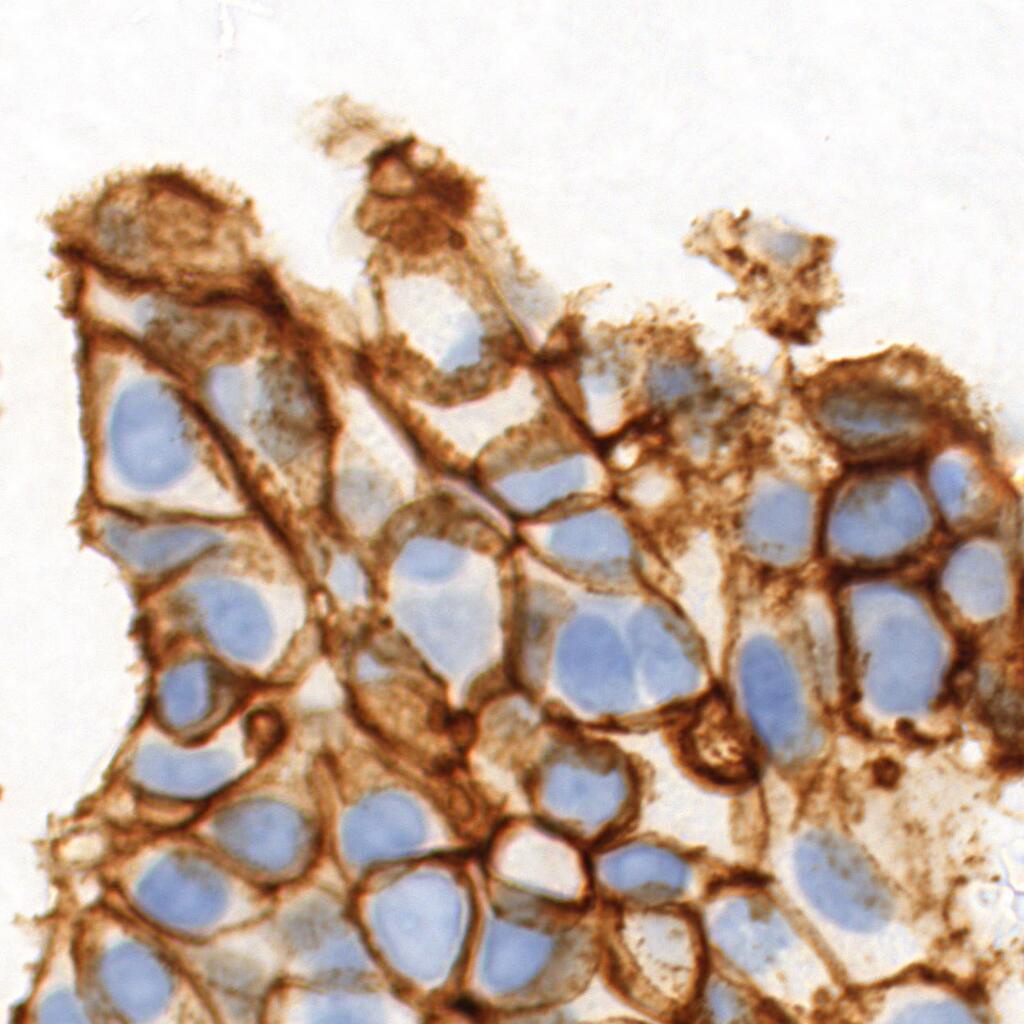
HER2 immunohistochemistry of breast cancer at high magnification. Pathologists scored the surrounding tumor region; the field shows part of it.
Region's HER2 IHC score: 3+
Interpretation: positive